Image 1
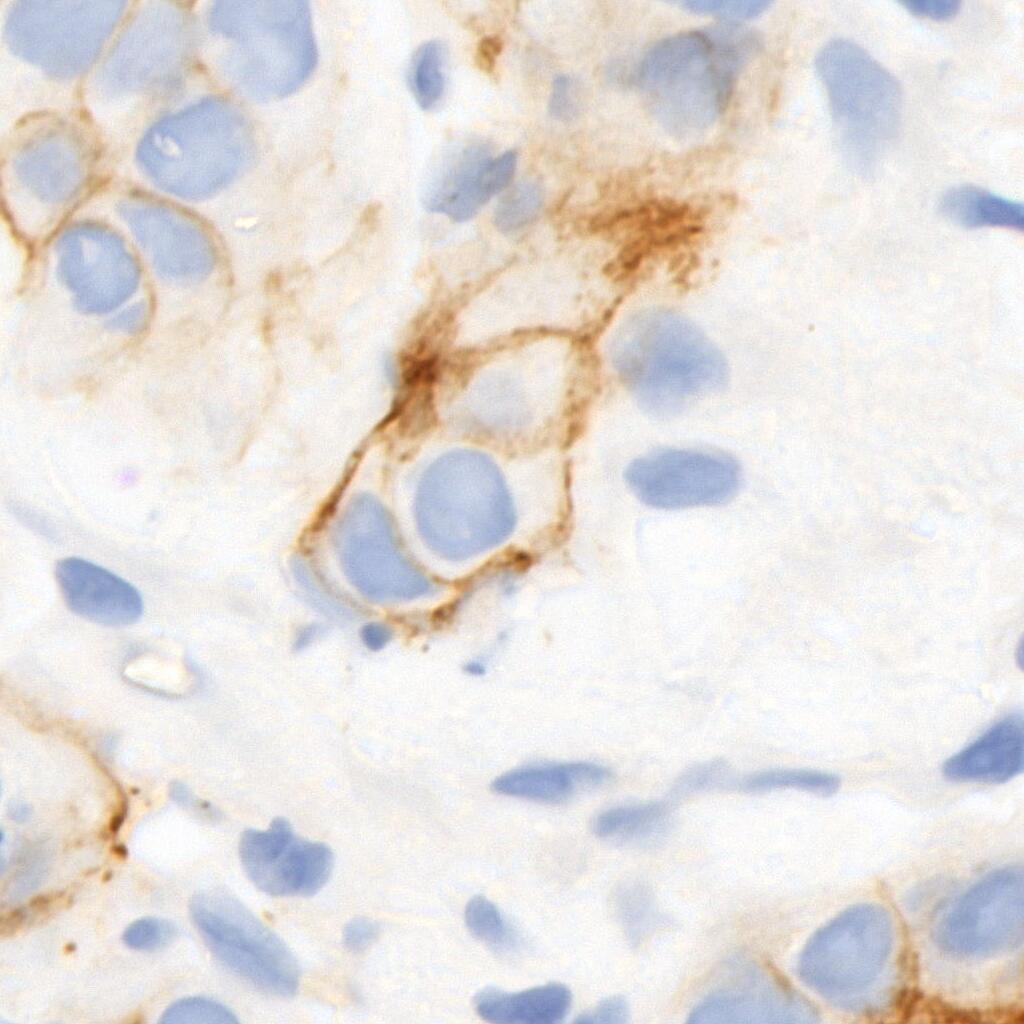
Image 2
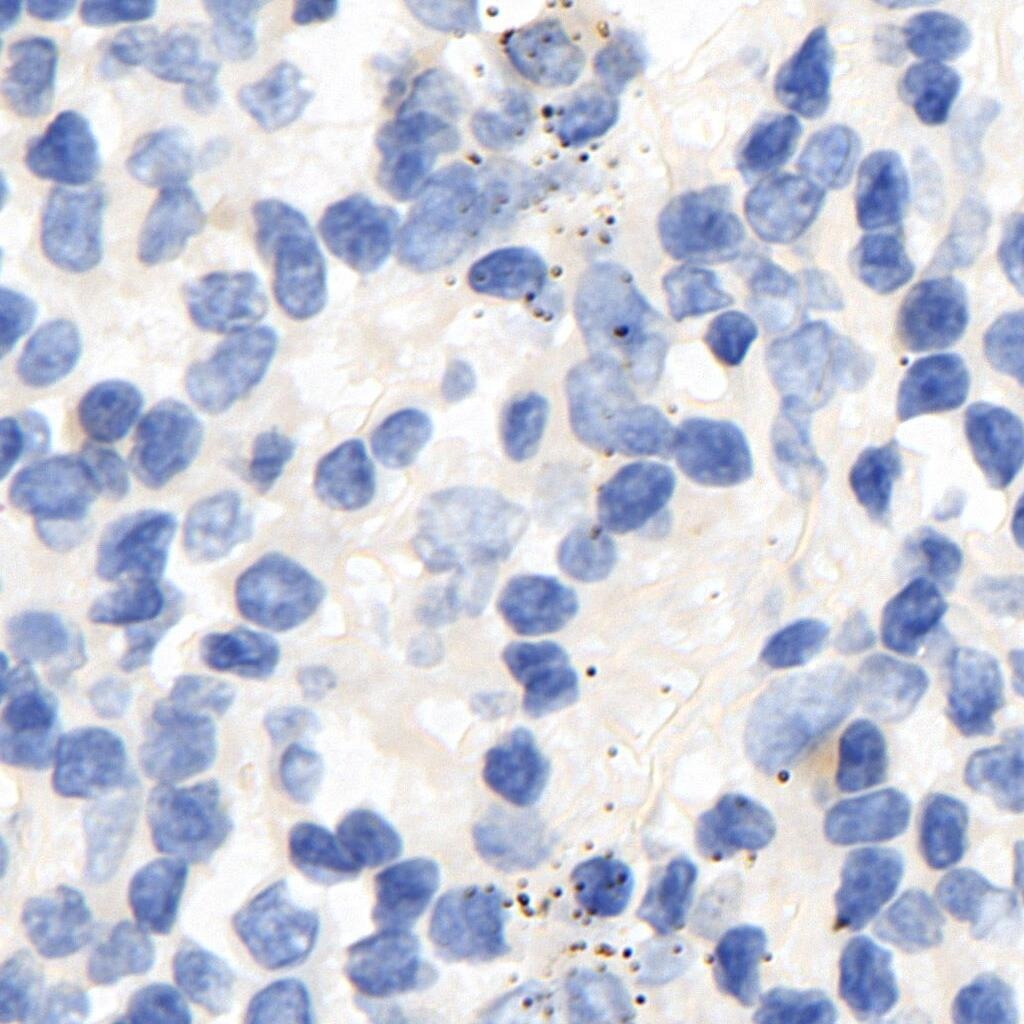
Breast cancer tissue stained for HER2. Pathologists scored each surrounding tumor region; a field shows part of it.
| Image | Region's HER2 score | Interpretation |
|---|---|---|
| 1 | 1+ | negative |
| 2 | 0 | negative |